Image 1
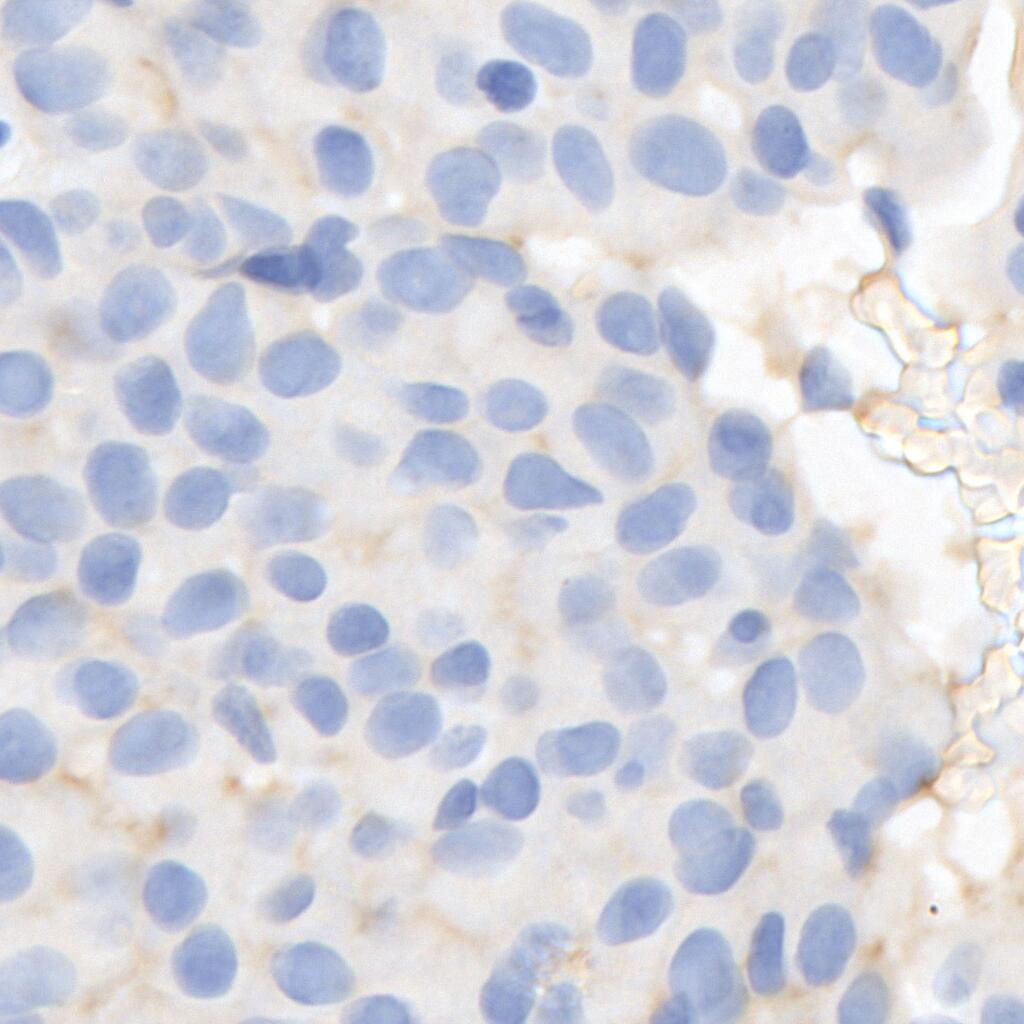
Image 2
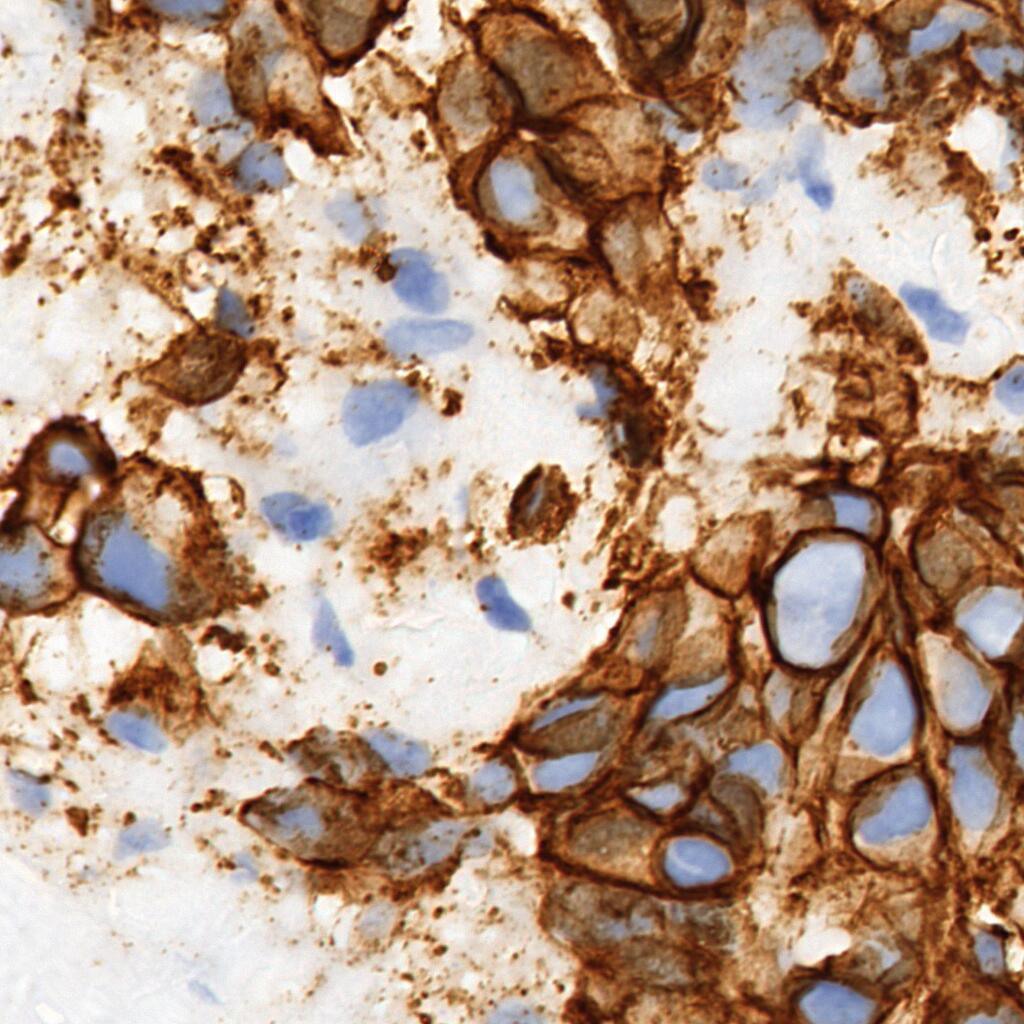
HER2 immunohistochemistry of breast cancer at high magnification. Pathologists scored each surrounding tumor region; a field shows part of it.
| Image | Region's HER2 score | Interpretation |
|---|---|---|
| 1 | 0 | negative |
| 2 | 3+ | positive |